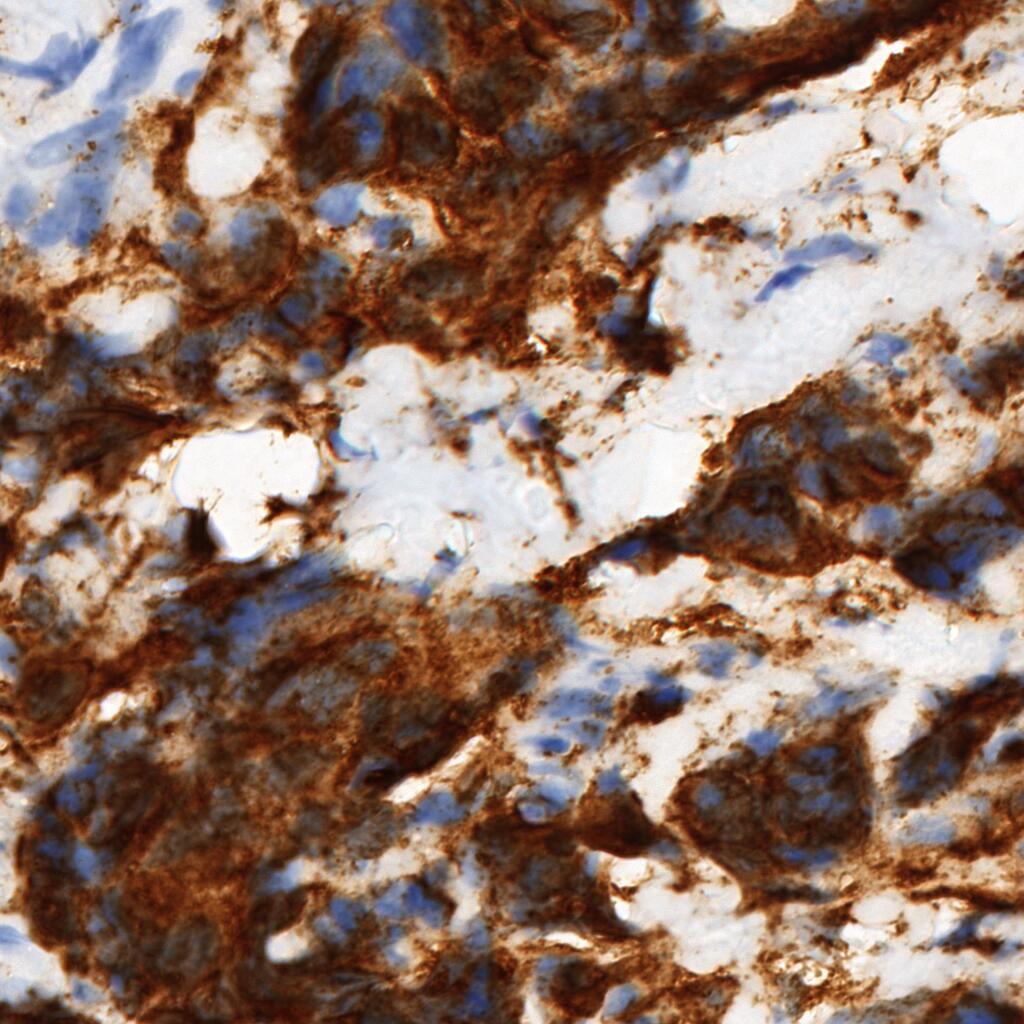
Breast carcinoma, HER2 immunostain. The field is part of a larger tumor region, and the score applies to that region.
{"region_her2_score": "3+", "interpretation": "positive"}